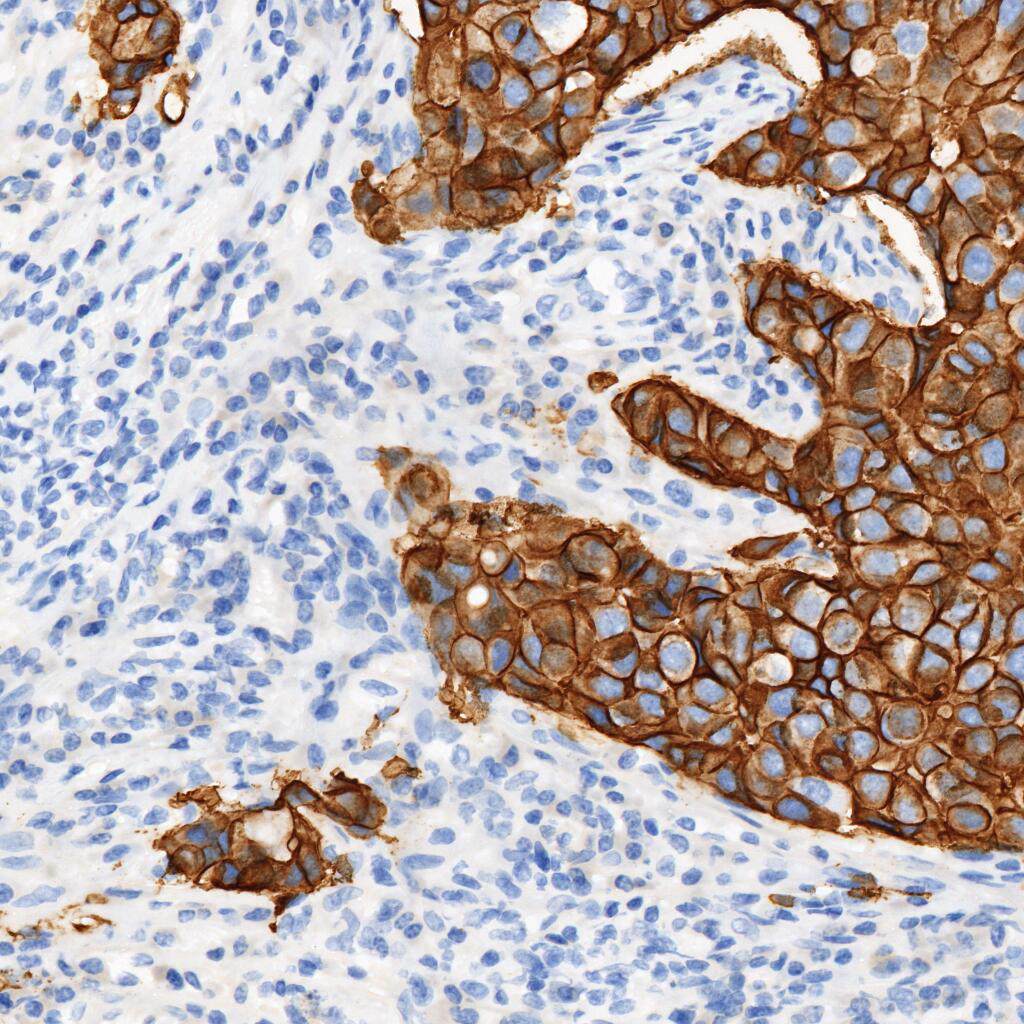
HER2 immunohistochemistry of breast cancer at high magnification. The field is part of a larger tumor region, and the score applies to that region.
HER2 score of the region: 3+
Interpretation: positive